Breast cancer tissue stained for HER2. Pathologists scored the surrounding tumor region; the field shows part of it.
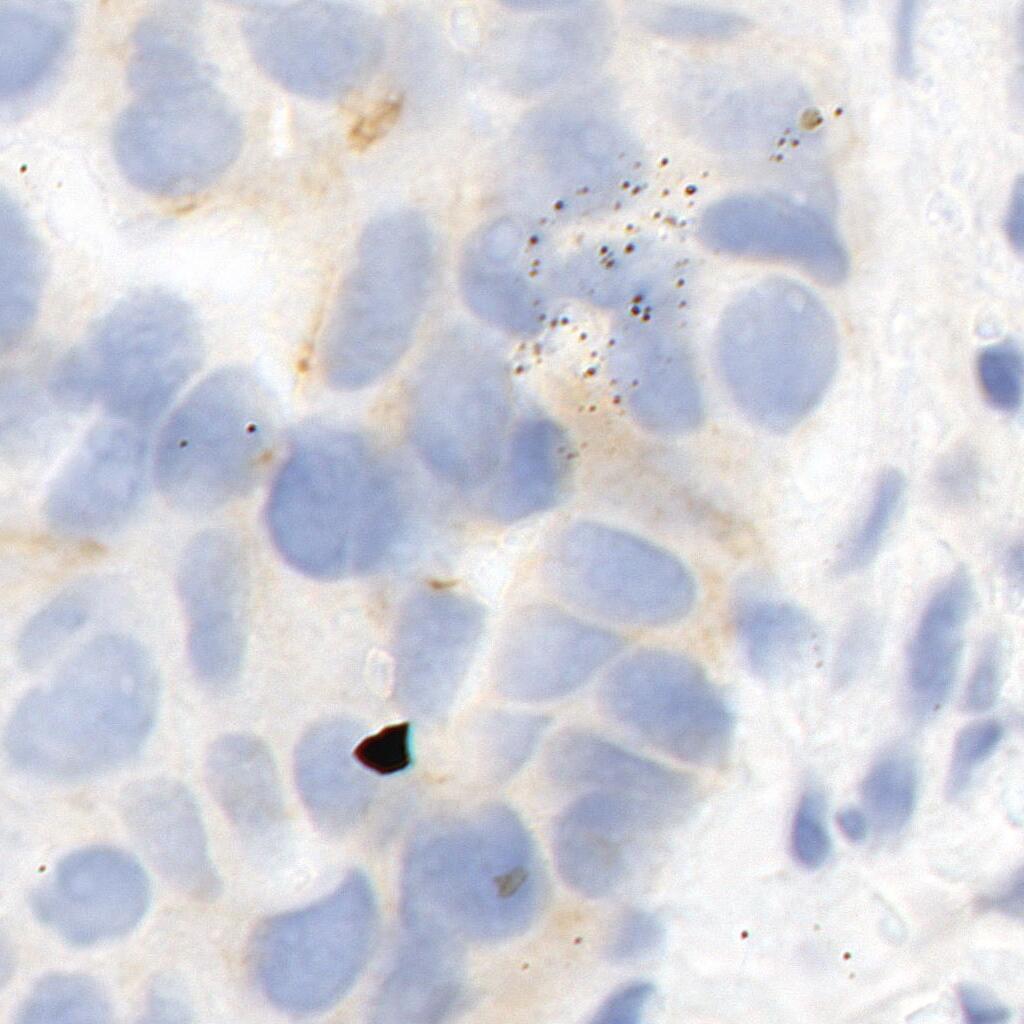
HER2 score of the region: 0, negative. A patient's HER2 score is read over the whole tumor, not one field.